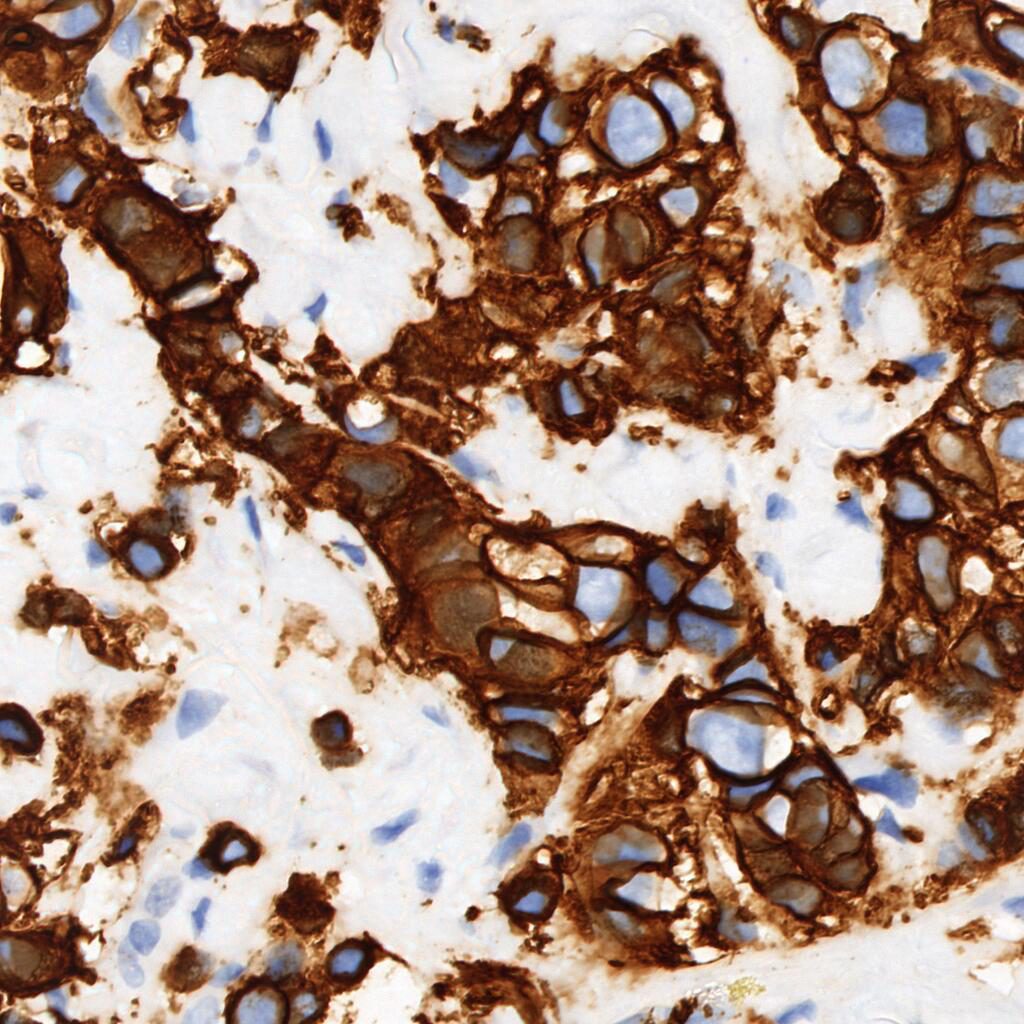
Breast carcinoma, HER2 immunostain.
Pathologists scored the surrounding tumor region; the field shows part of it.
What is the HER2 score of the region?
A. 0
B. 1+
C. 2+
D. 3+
D. 3+